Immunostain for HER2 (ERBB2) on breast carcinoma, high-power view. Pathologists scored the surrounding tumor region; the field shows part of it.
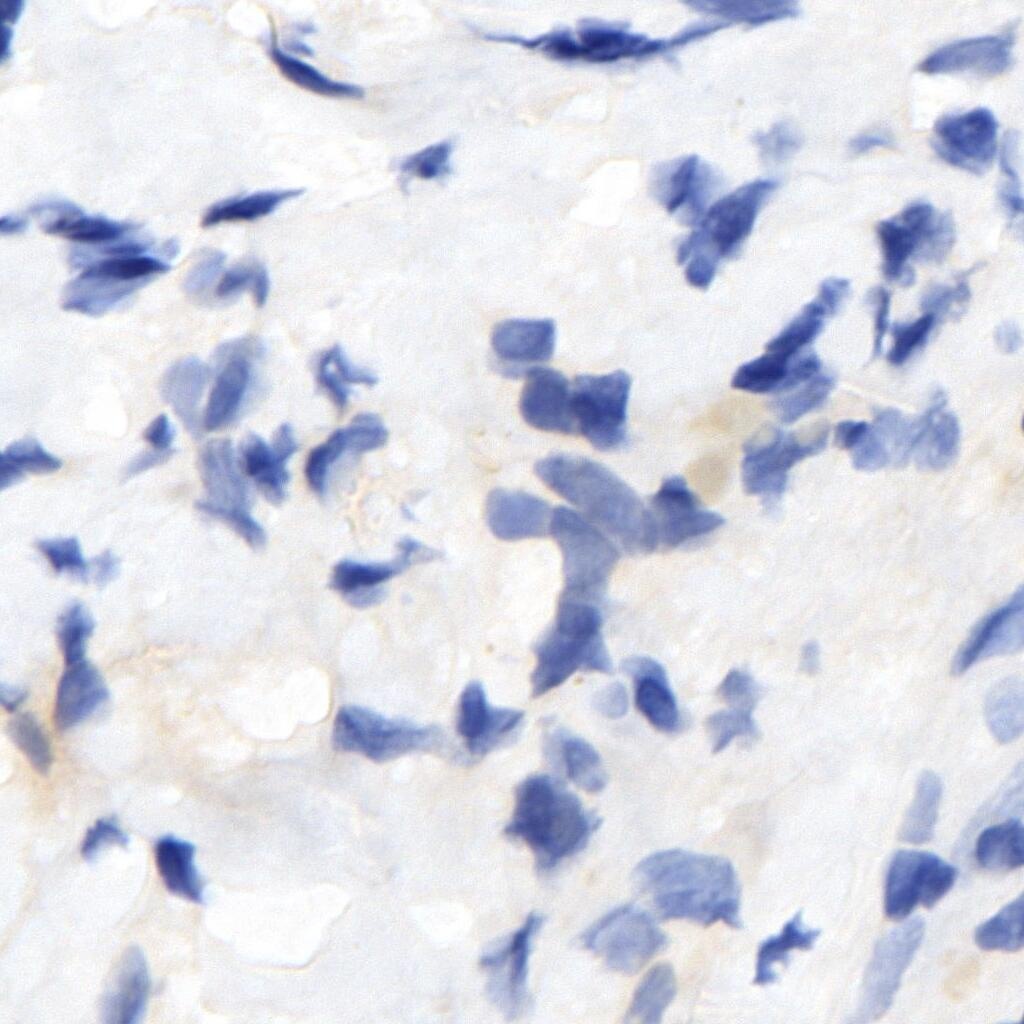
IHC score of the tumor region: 0
Interpretation: negative